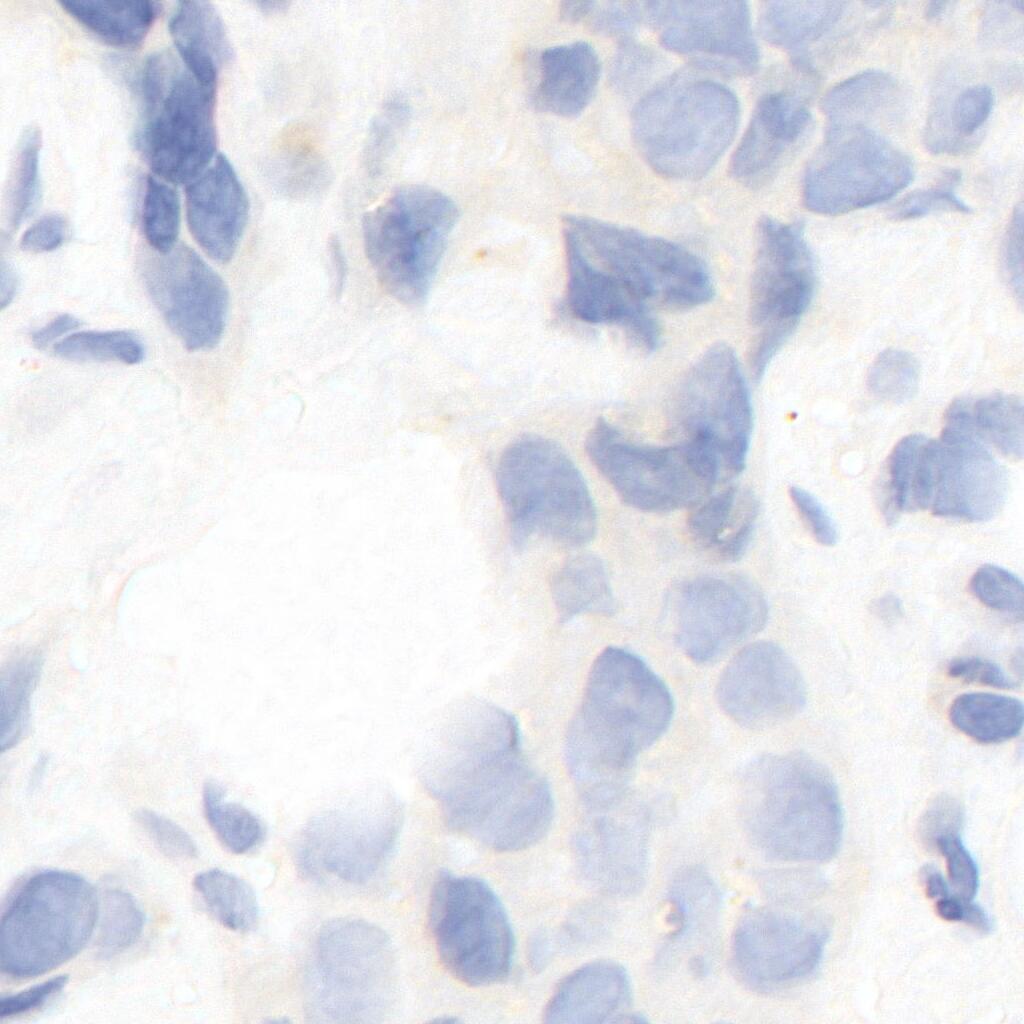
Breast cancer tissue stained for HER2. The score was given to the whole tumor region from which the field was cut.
Region's HER2 IHC score: 0 (negative).